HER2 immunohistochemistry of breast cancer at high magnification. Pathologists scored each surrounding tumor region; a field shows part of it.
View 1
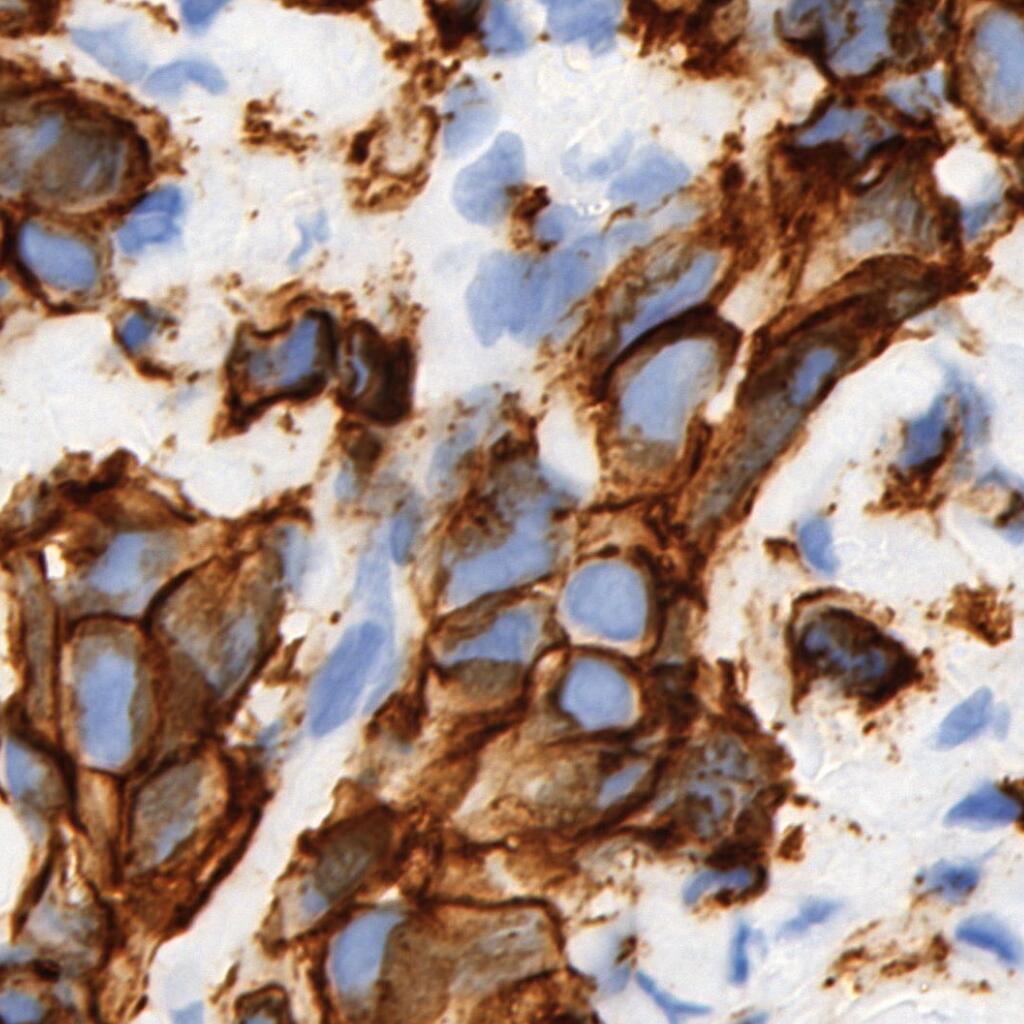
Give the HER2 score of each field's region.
The region is positive for HER2 by immunohistochemistry (score 3+).
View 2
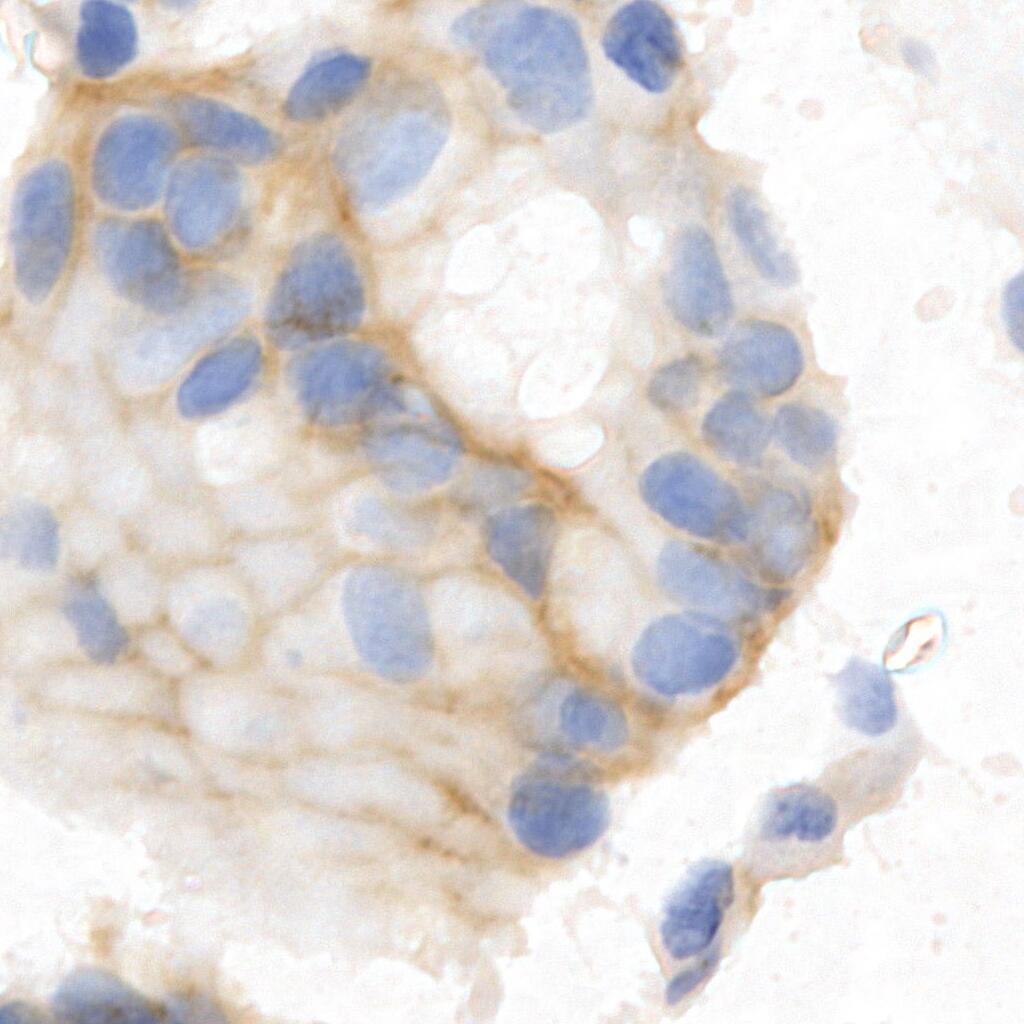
The region is negative for HER2 by immunohistochemistry (score 1+).
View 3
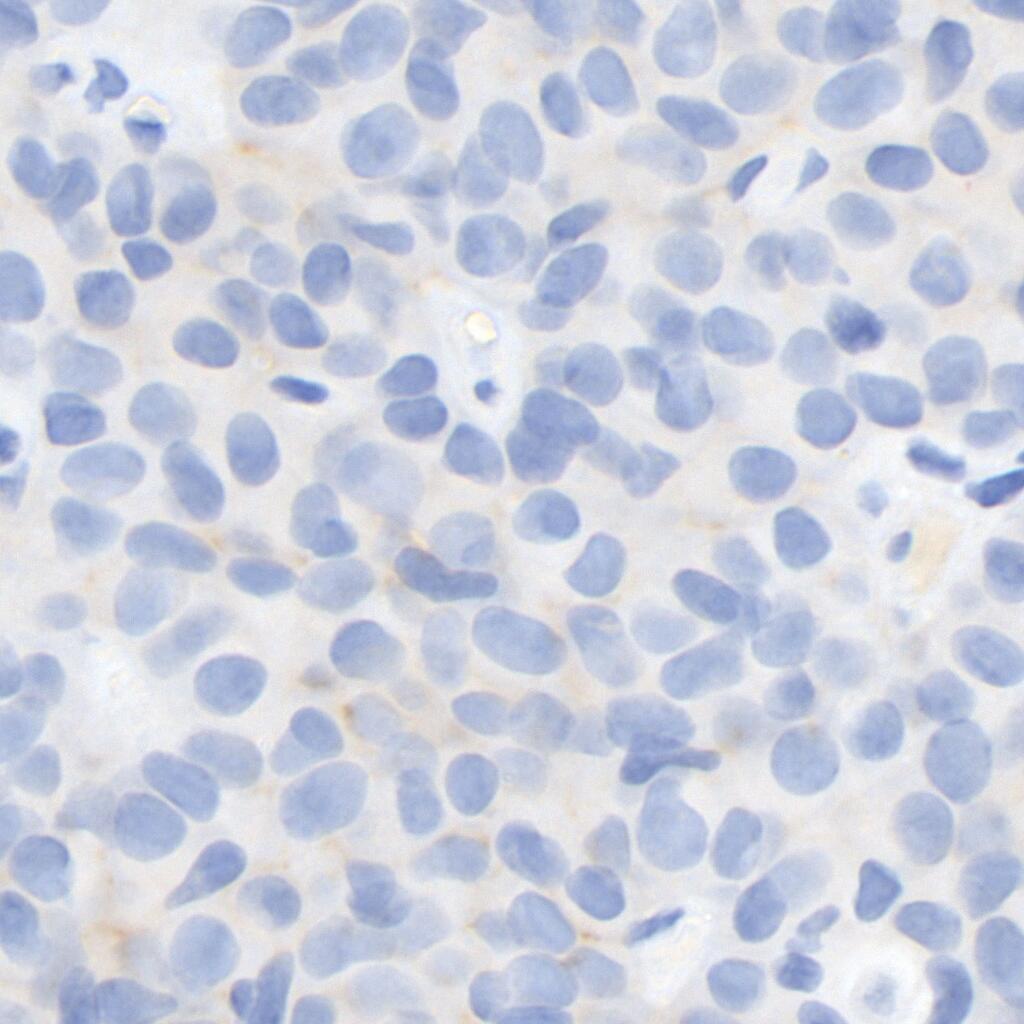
The region is negative for HER2 by immunohistochemistry (score 0).